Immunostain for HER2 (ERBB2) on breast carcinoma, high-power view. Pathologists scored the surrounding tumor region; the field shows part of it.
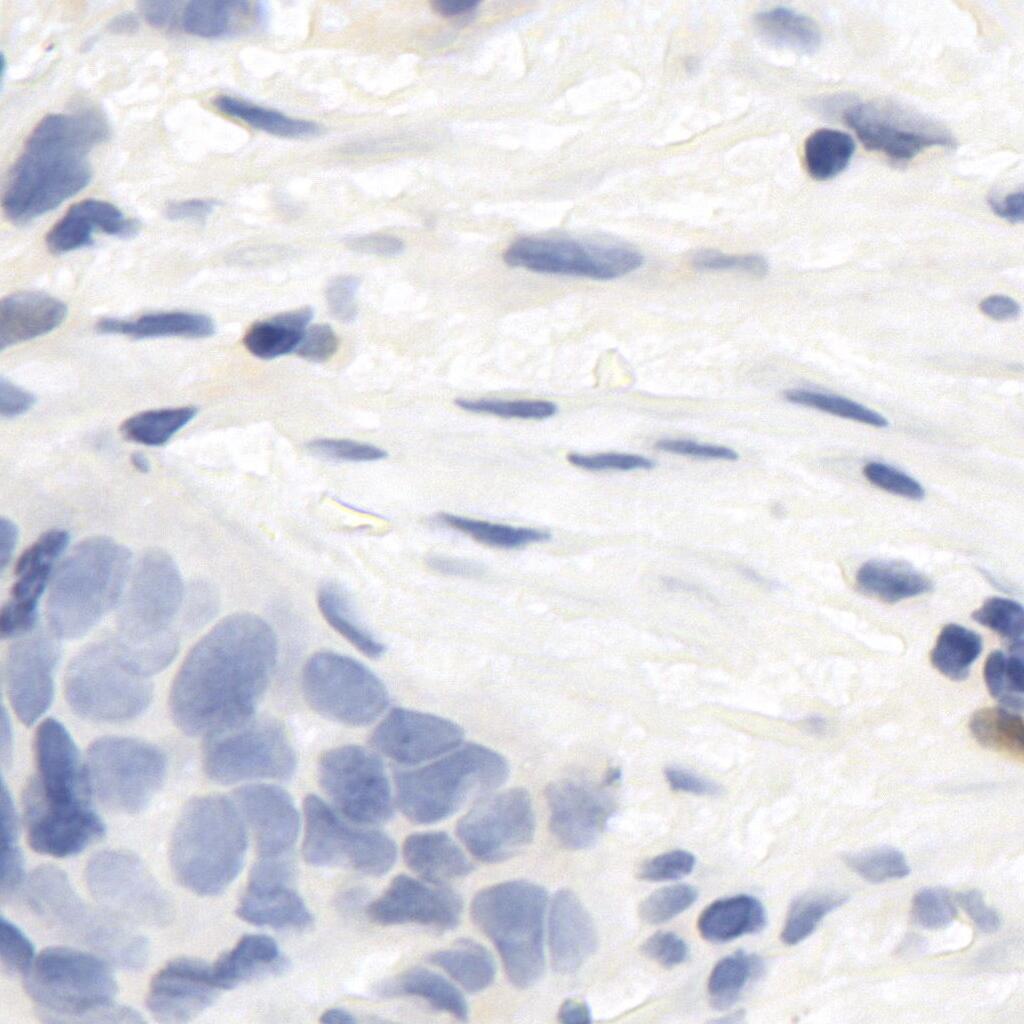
{"region_her2_ihc_score": "0", "interpretation": "negative"}